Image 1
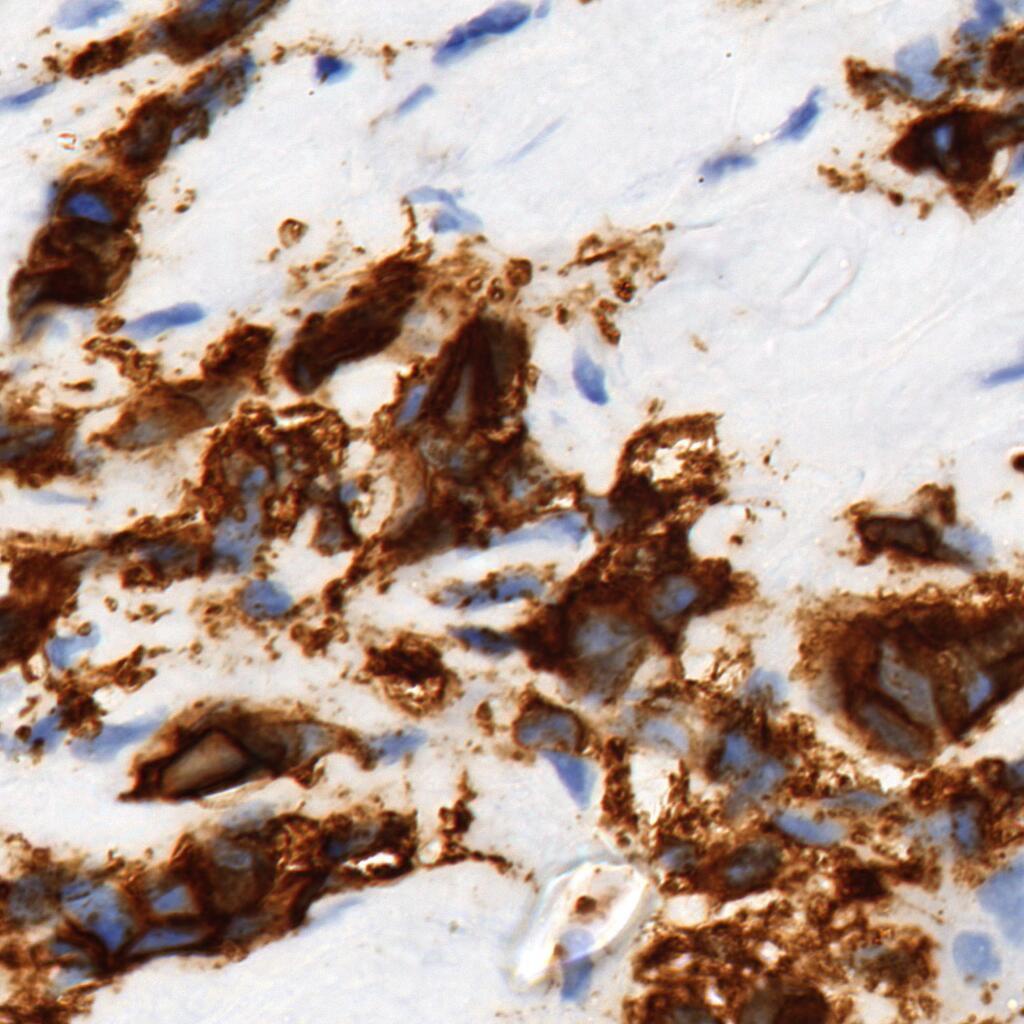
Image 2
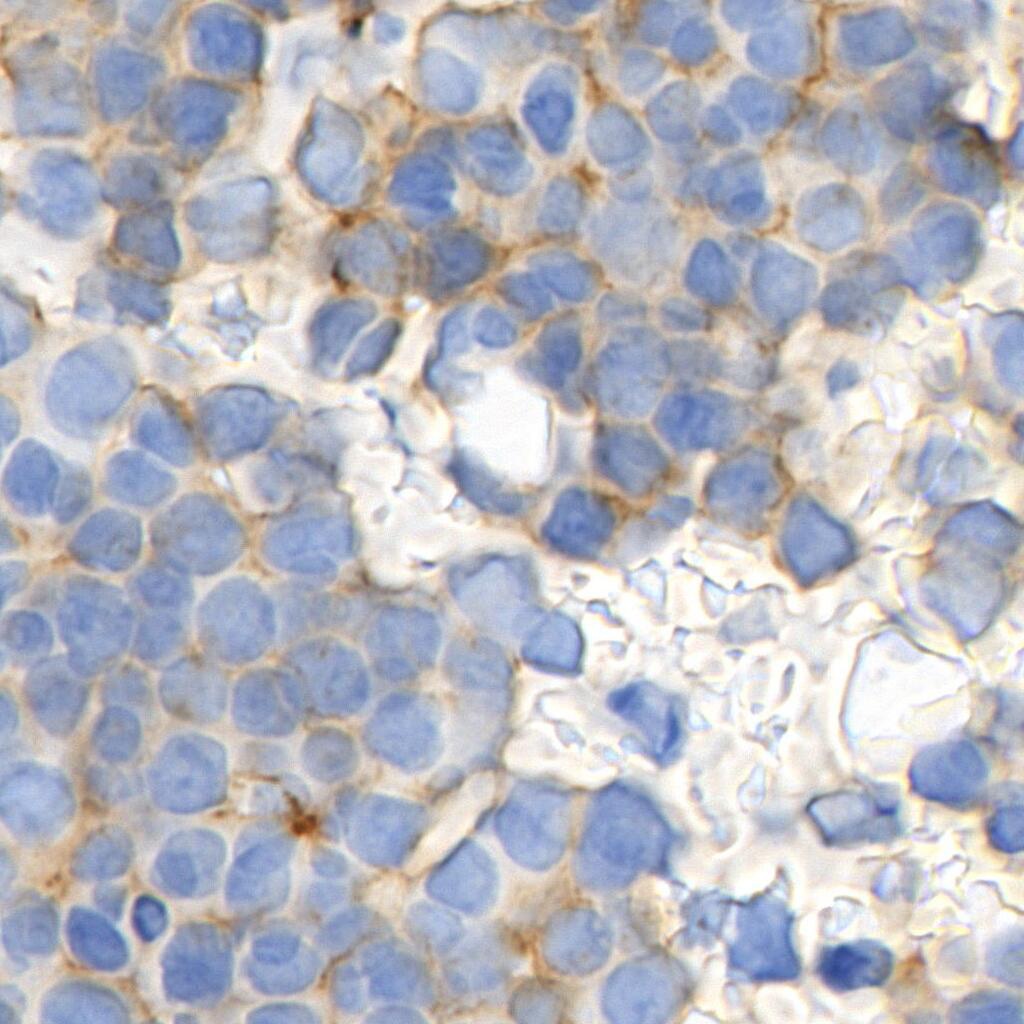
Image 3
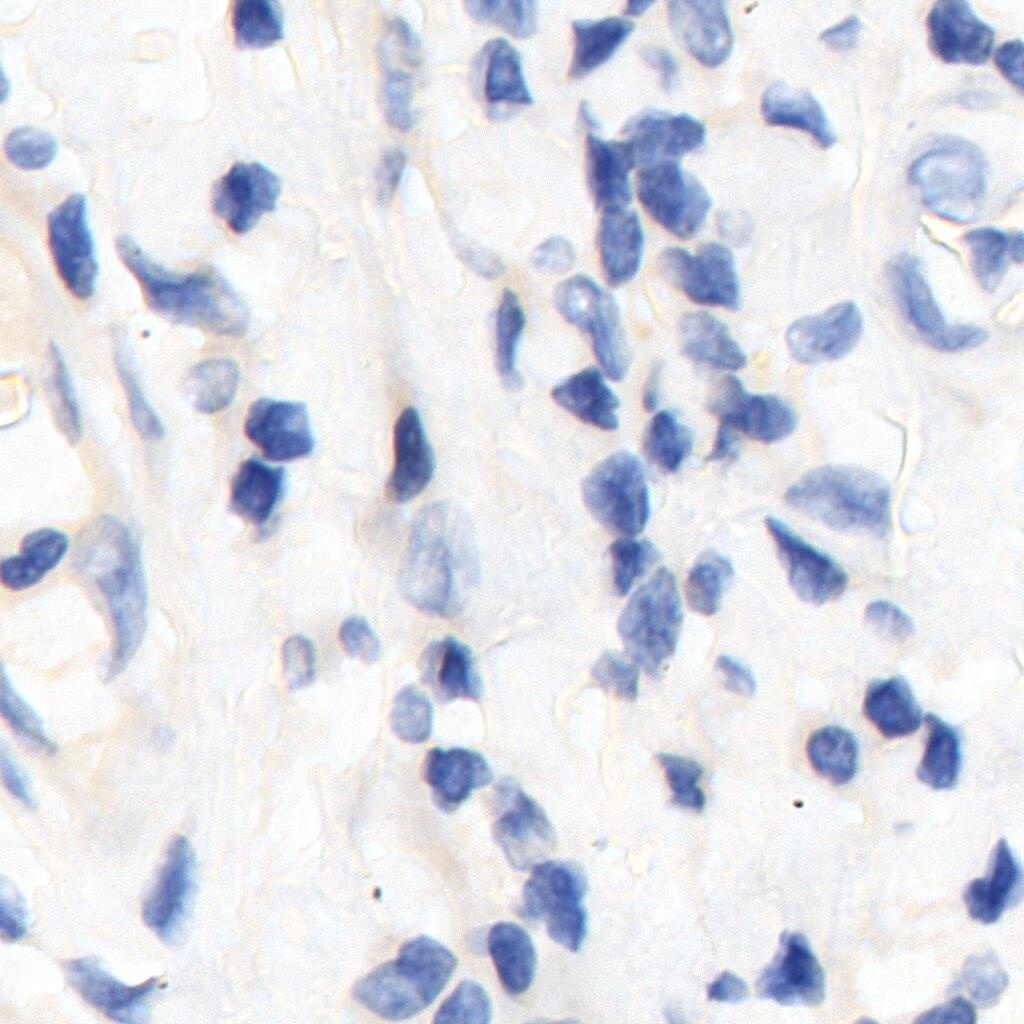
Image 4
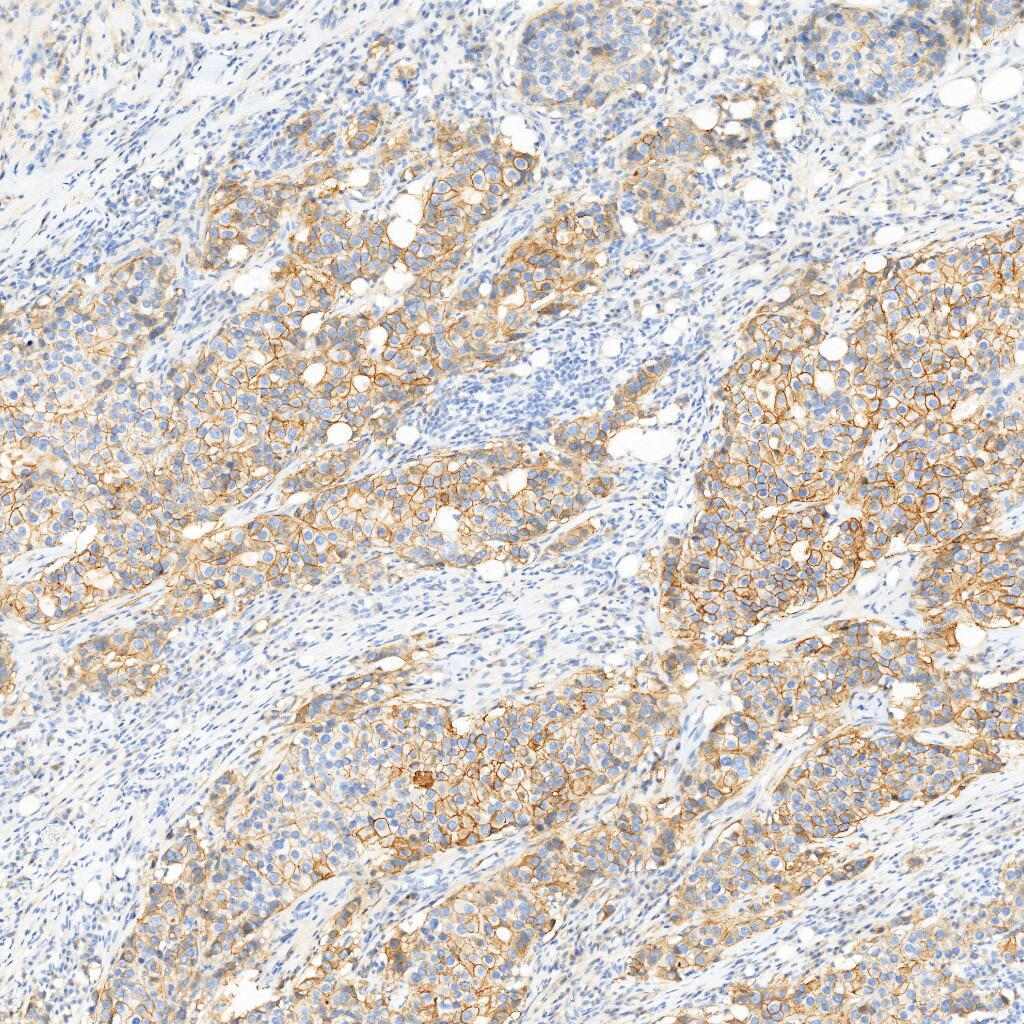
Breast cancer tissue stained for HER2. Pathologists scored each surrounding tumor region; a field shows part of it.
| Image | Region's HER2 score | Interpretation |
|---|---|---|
| 1 | 3+ | positive |
| 2 | 1+ | negative |
| 3 | 0 | negative |
| 4 | 2+ | equivocal |